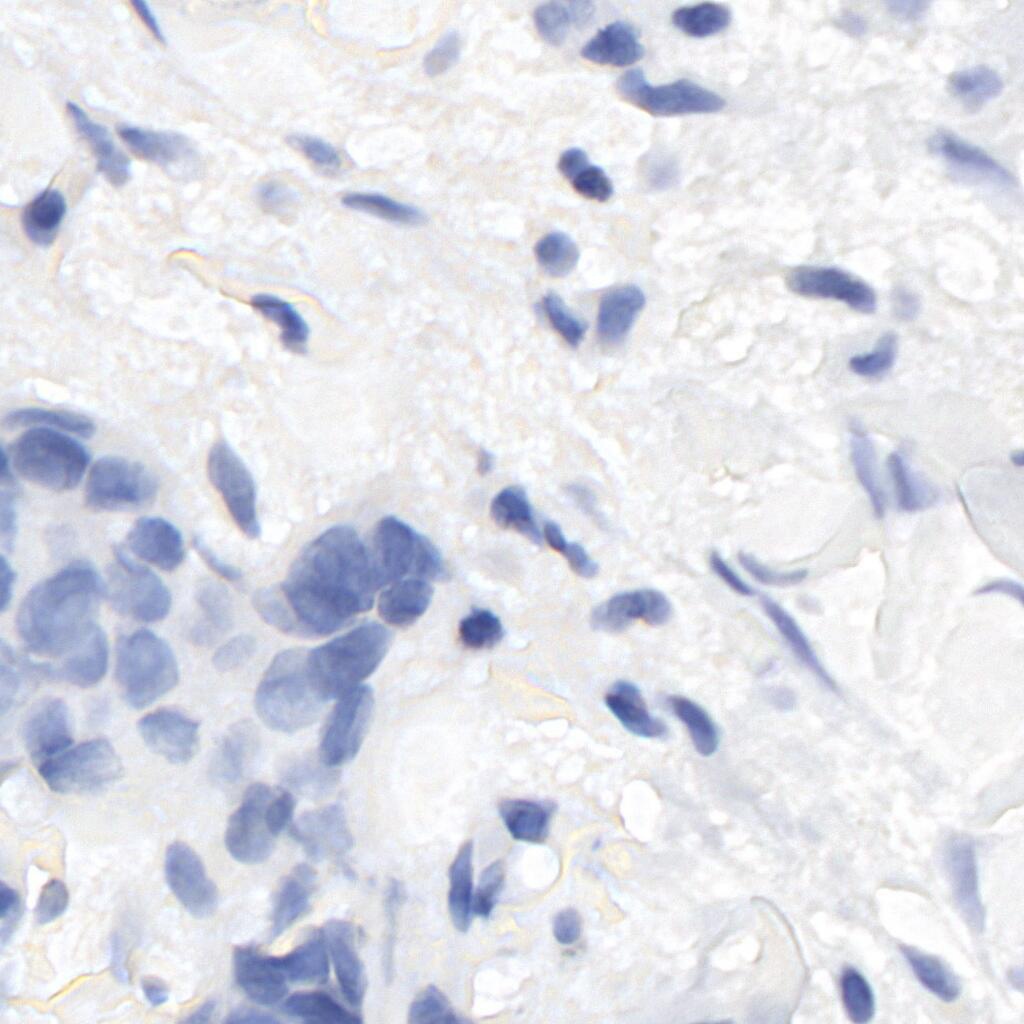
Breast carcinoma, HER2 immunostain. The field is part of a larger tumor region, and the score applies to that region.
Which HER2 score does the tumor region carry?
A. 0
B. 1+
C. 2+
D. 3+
A. 0